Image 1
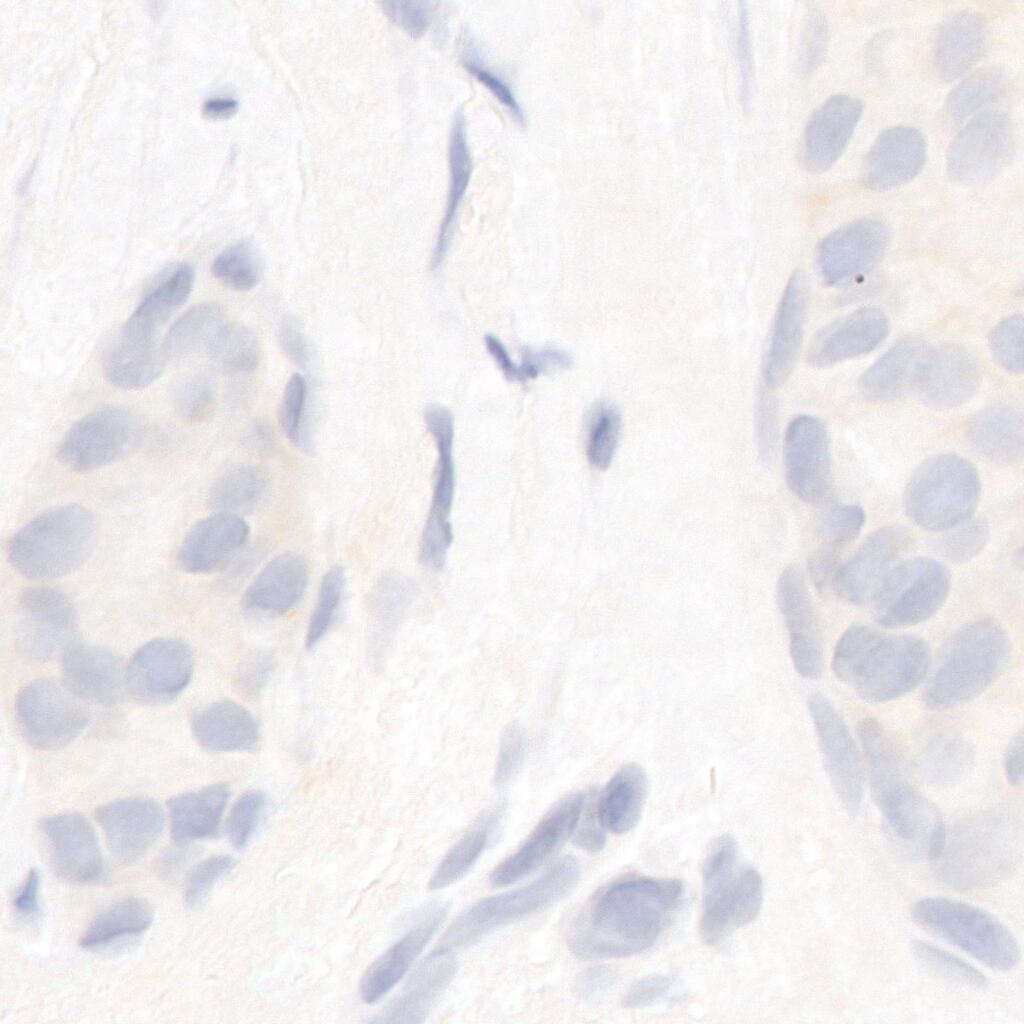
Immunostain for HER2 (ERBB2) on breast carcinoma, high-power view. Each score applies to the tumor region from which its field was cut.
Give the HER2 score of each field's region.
Region's HER2 IHC score: 0, negative.
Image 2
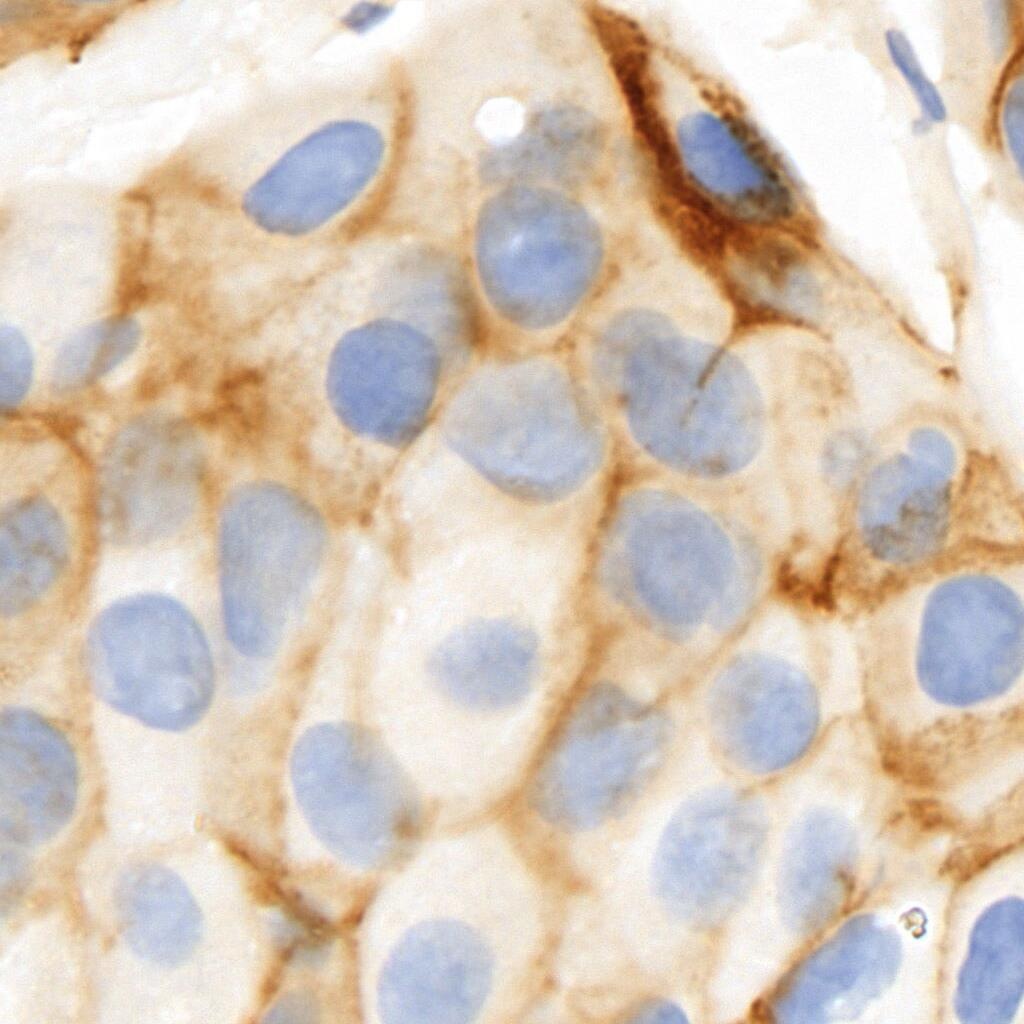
The region scores 2+, a score defined as weak to moderate complete membrane staining in more than 10% of tumor cells. The result is equivocal.